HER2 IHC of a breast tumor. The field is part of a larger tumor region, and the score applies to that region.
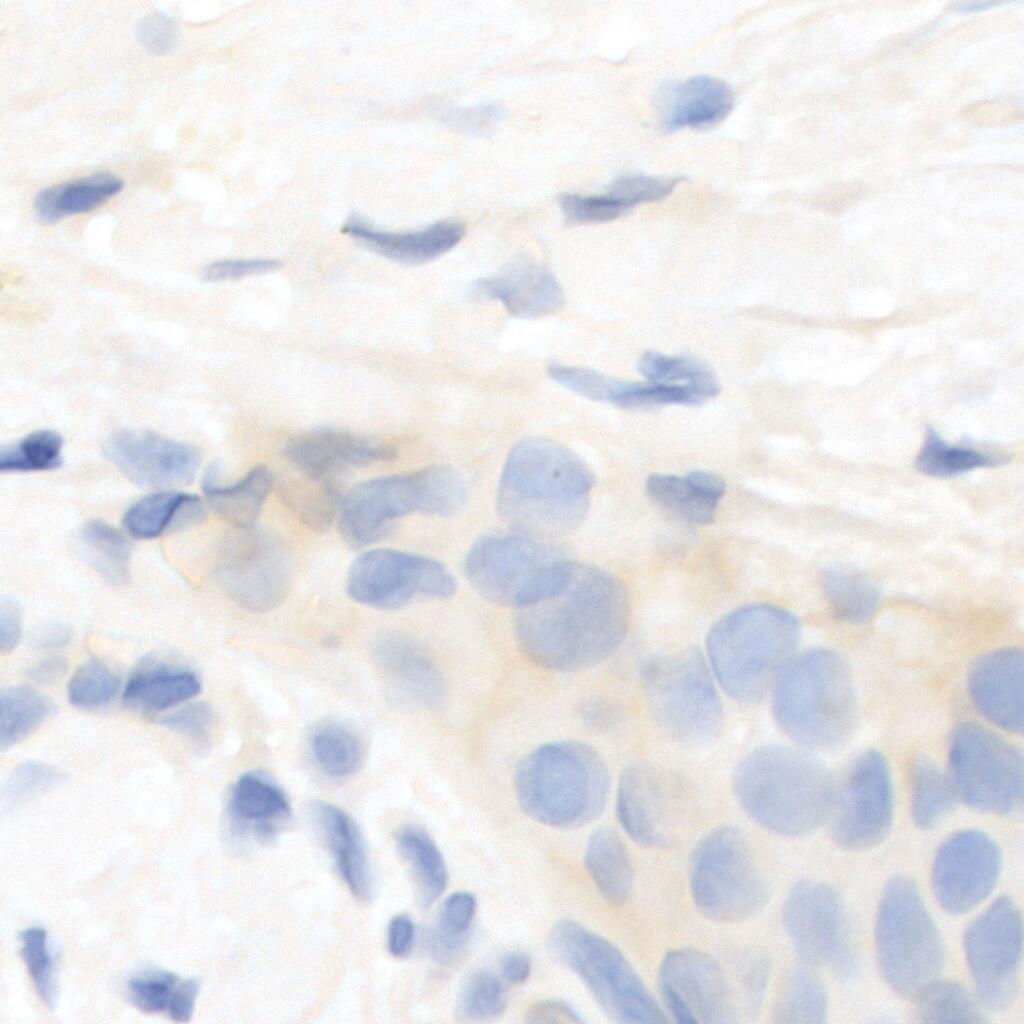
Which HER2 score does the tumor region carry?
HER2 score of the region: 0, negative.